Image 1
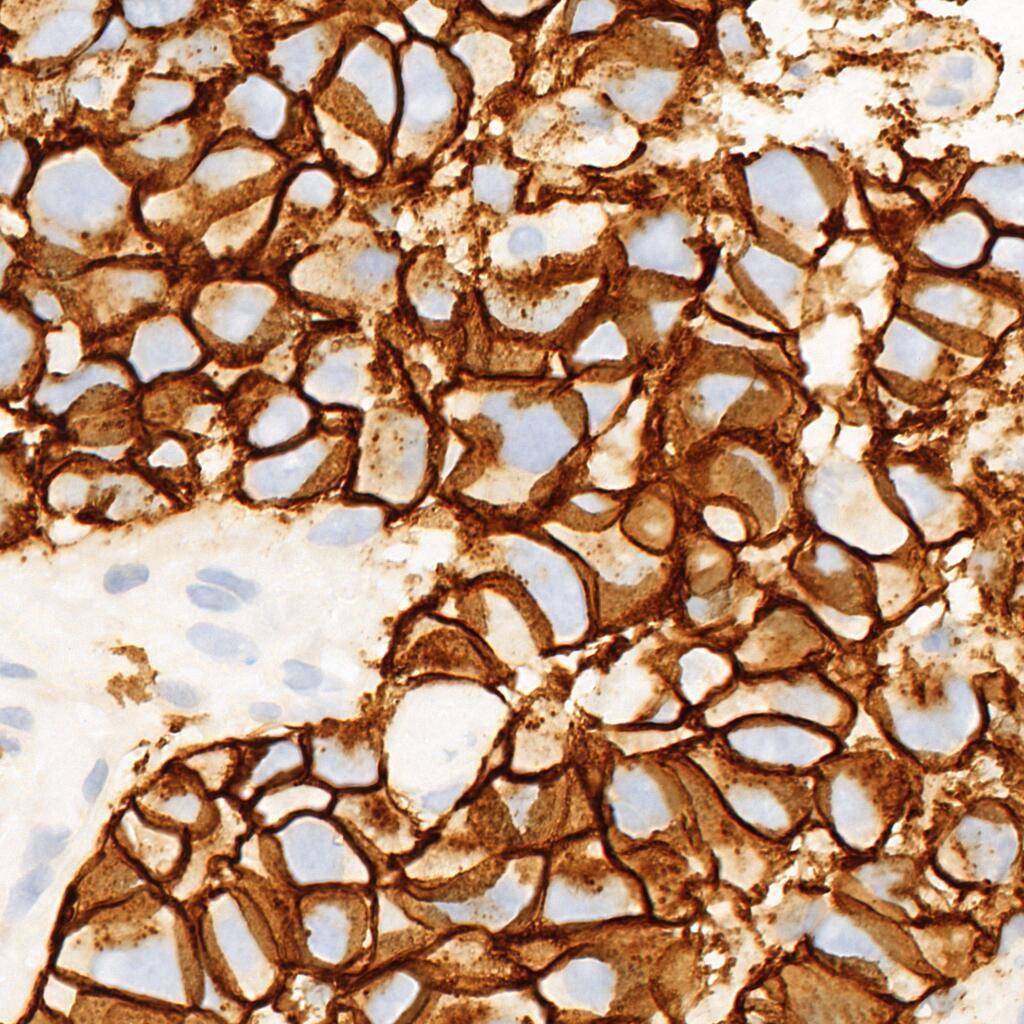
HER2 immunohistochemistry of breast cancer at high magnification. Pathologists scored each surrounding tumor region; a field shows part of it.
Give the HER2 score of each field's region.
The region scores 3+, a score defined as intense, complete circumferential membrane staining in over 10% of tumor cells. The result is positive.
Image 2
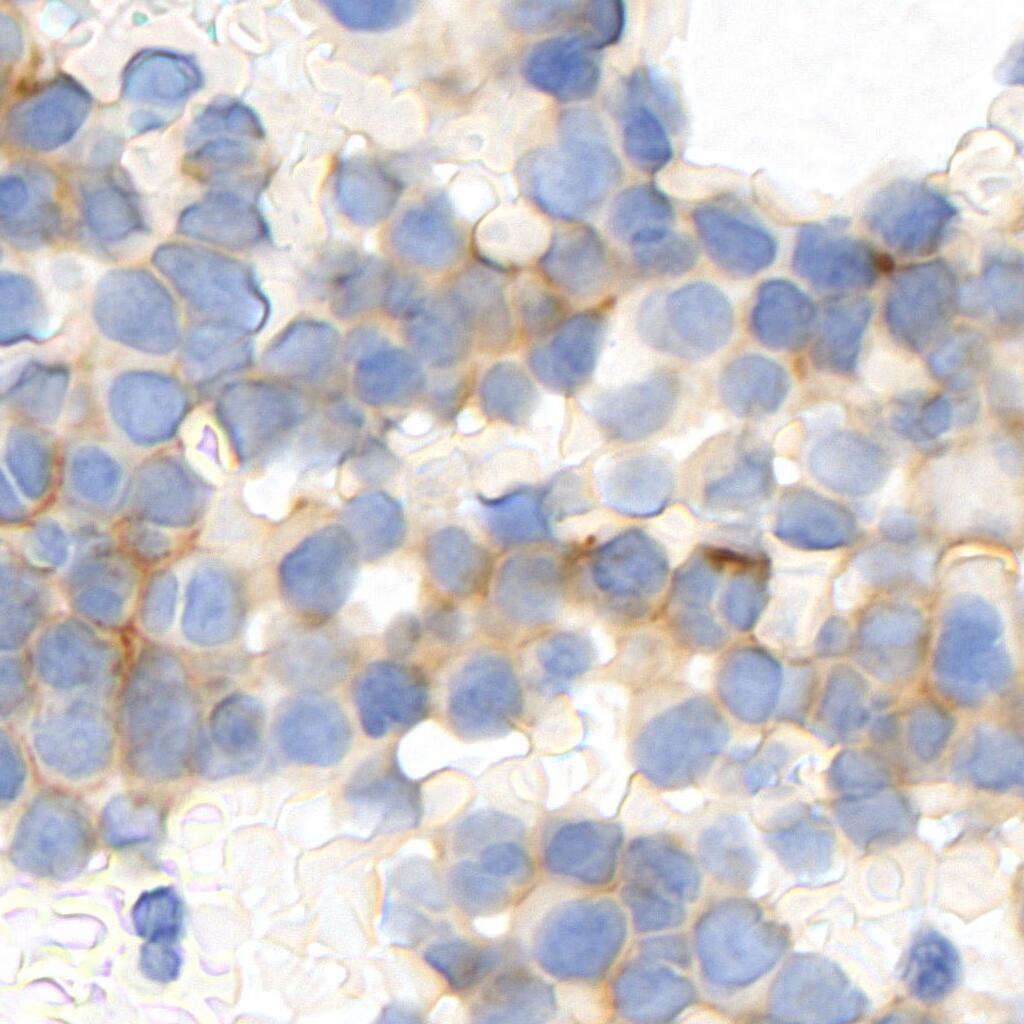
The region is negative for HER2 by immunohistochemistry (score 1+).